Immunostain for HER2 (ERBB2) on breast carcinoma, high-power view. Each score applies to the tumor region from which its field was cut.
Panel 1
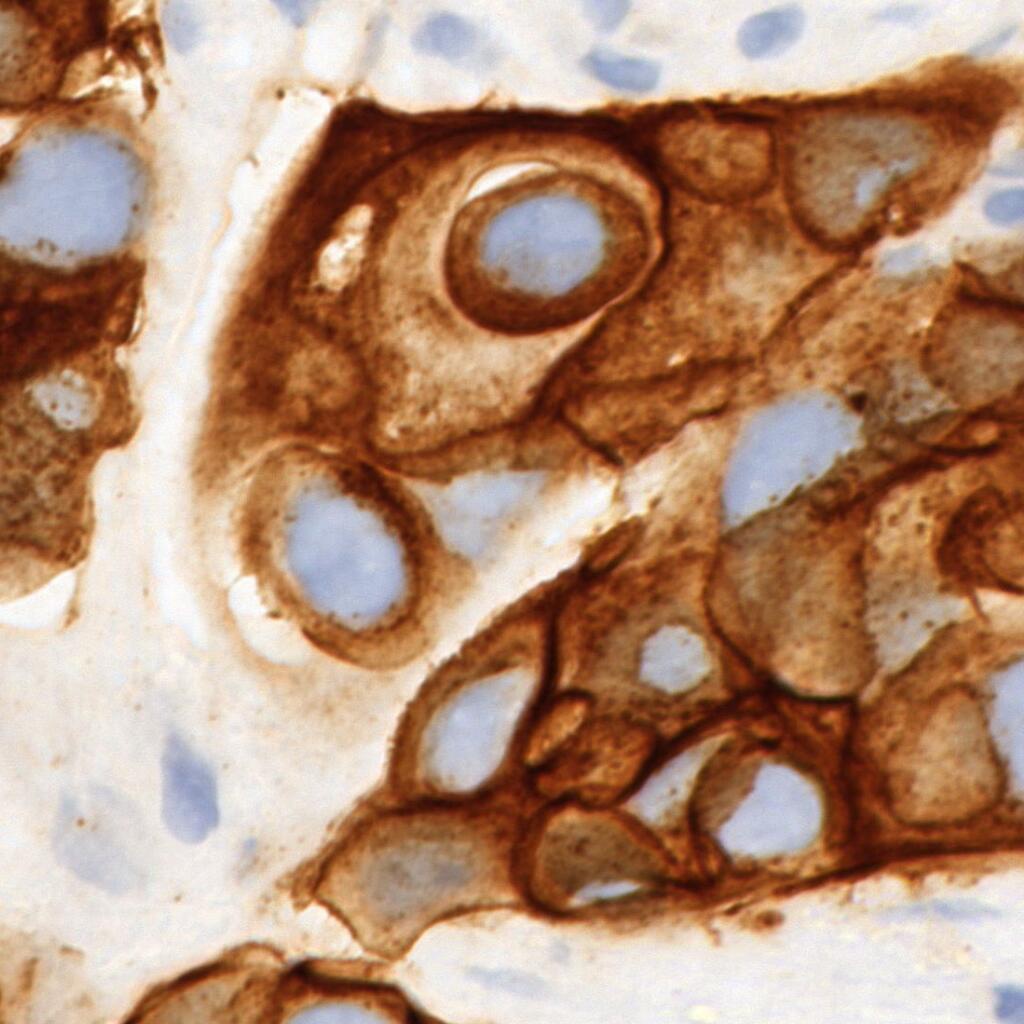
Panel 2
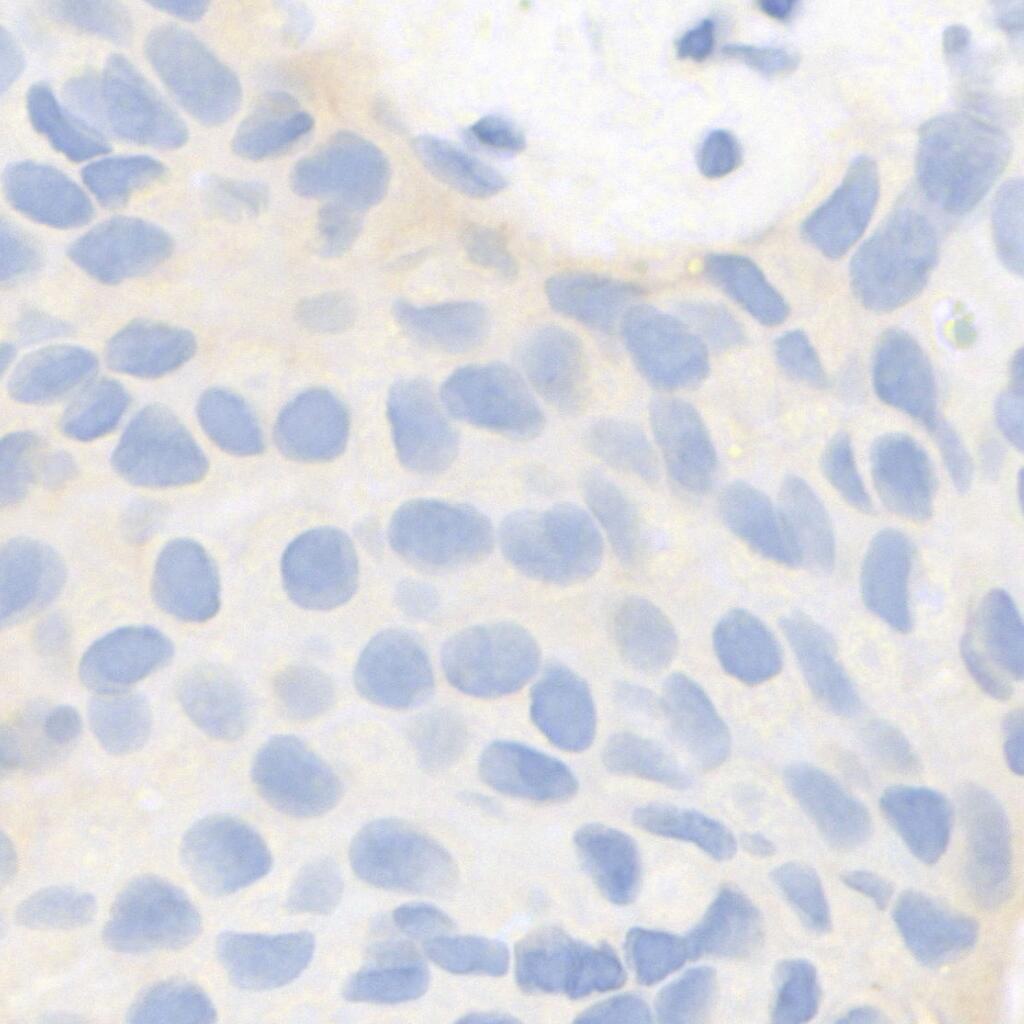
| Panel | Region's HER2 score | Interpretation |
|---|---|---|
| 1 | 3+ | positive |
| 2 | 0 | negative |